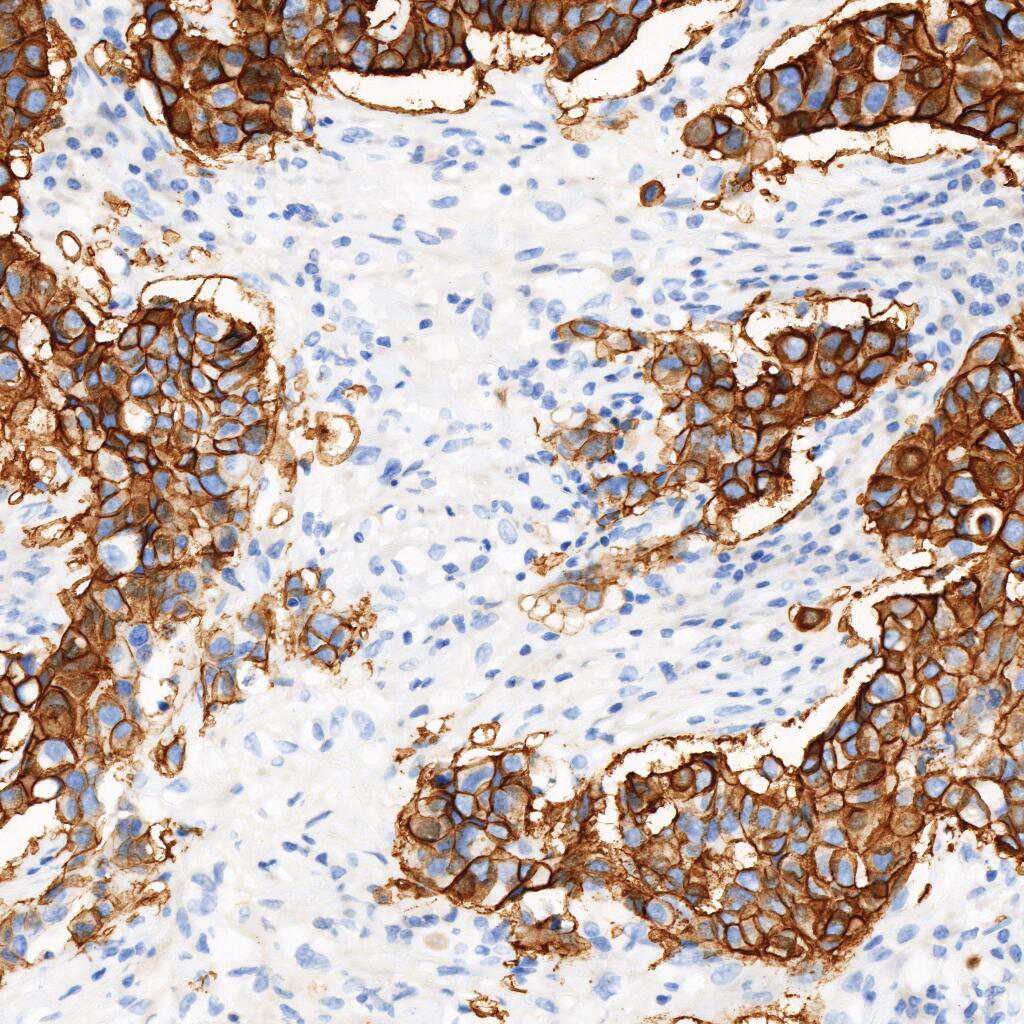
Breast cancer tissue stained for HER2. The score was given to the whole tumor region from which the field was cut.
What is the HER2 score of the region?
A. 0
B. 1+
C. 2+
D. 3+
D. 3+